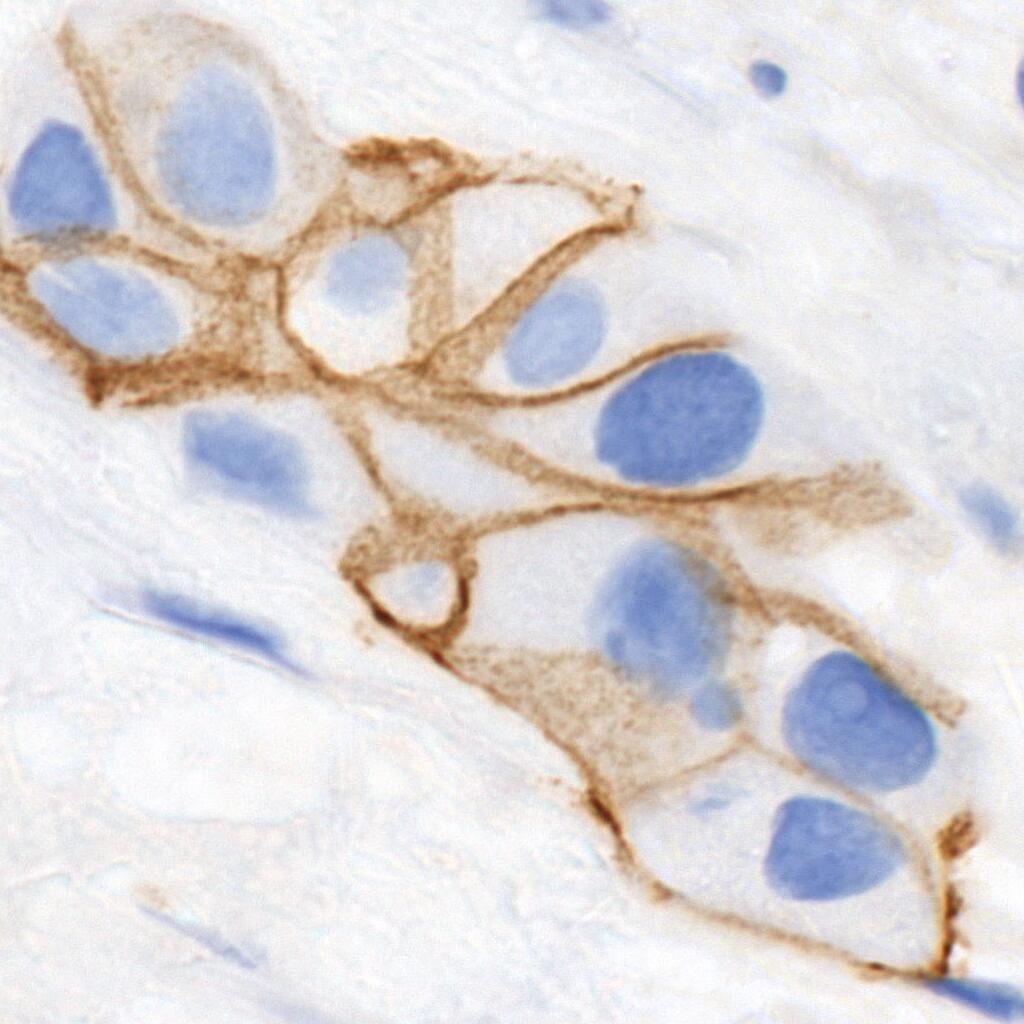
HER2 IHC of a breast tumor.
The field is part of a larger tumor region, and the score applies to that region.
The region scores 2+, a score defined as weak to moderate complete membrane staining in more than 10% of tumor cells. The result is equivocal.